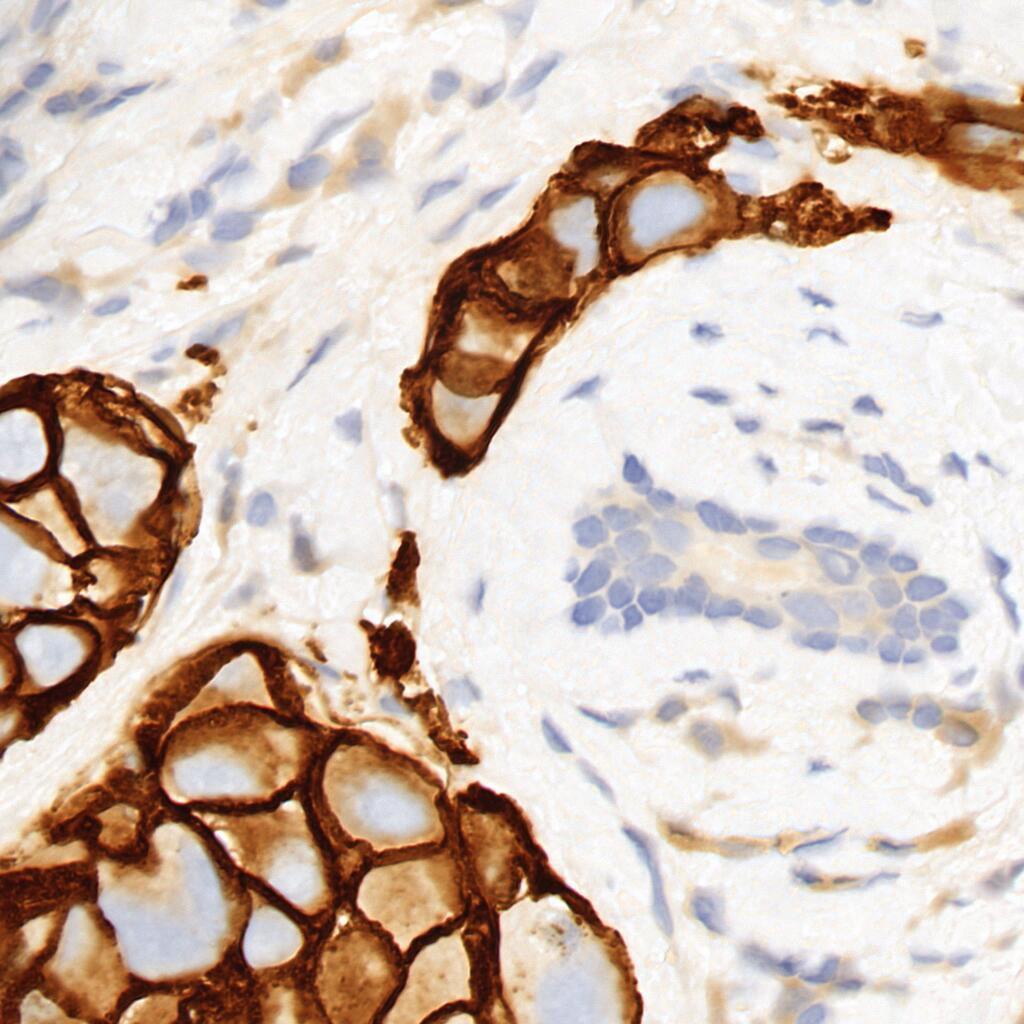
Breast cancer tissue stained for HER2.
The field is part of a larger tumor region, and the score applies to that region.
Region's HER2 IHC score: 3+, positive. A patient's HER2 score is read over the whole tumor, not one field.